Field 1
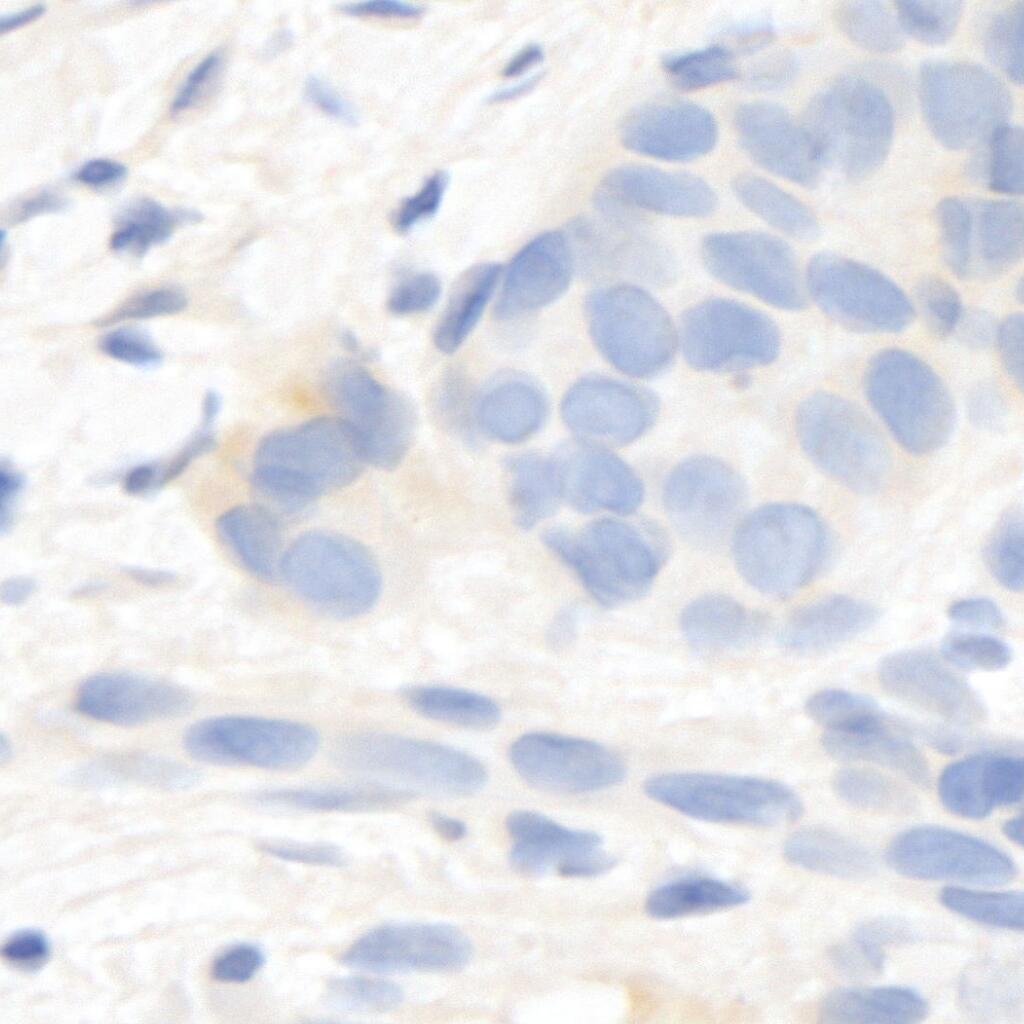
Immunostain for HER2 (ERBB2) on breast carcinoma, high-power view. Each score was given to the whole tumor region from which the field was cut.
Region's HER2 IHC score: 0
Interpretation: negative
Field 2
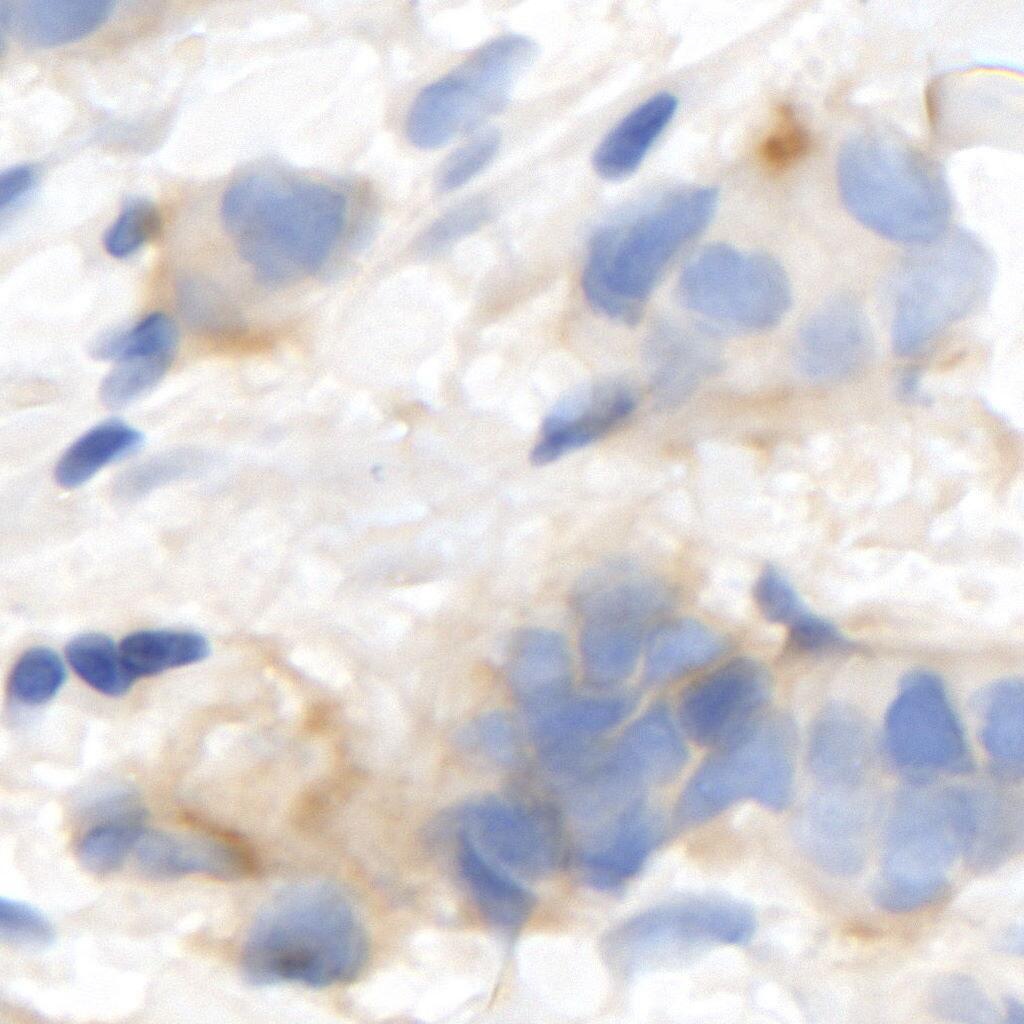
HER2 score of the region: 1+
Interpretation: negative